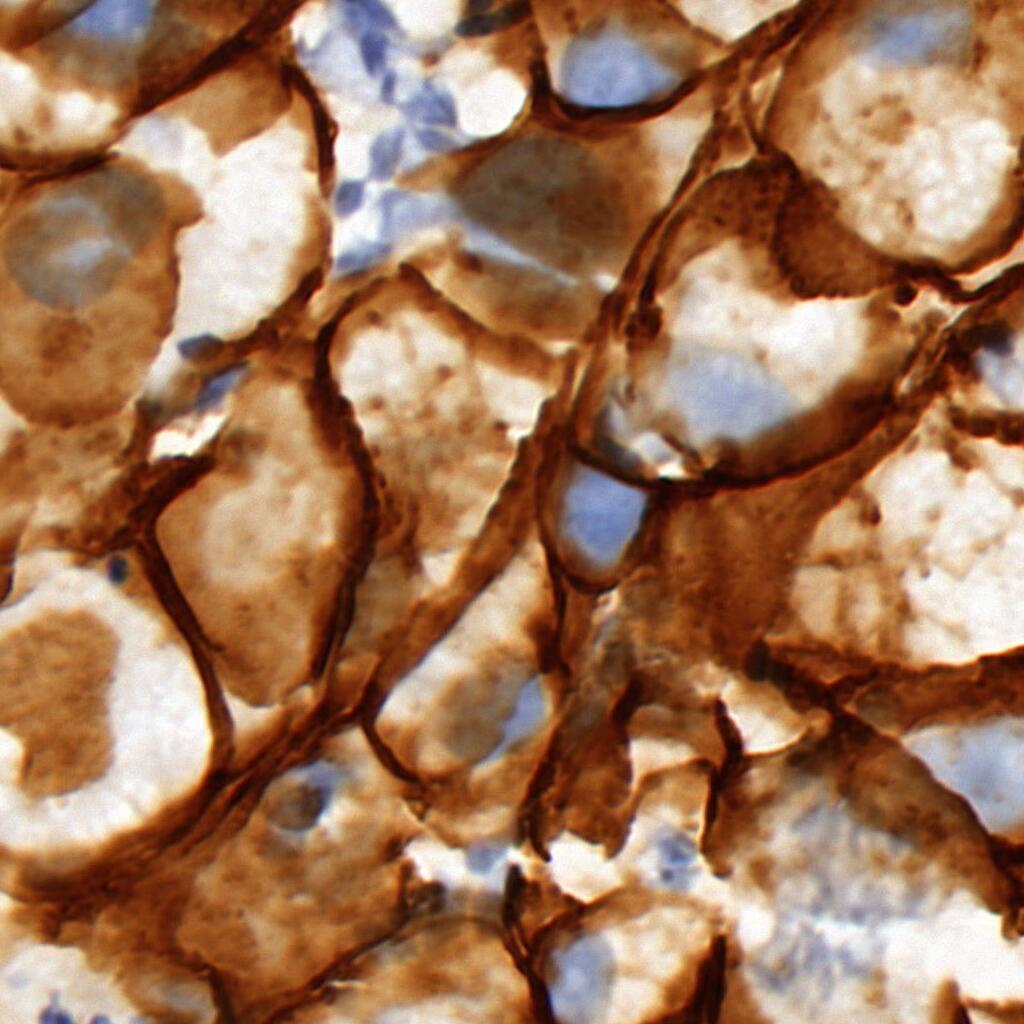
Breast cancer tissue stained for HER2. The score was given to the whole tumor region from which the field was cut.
IHC score of the tumor region: 3+ (positive).